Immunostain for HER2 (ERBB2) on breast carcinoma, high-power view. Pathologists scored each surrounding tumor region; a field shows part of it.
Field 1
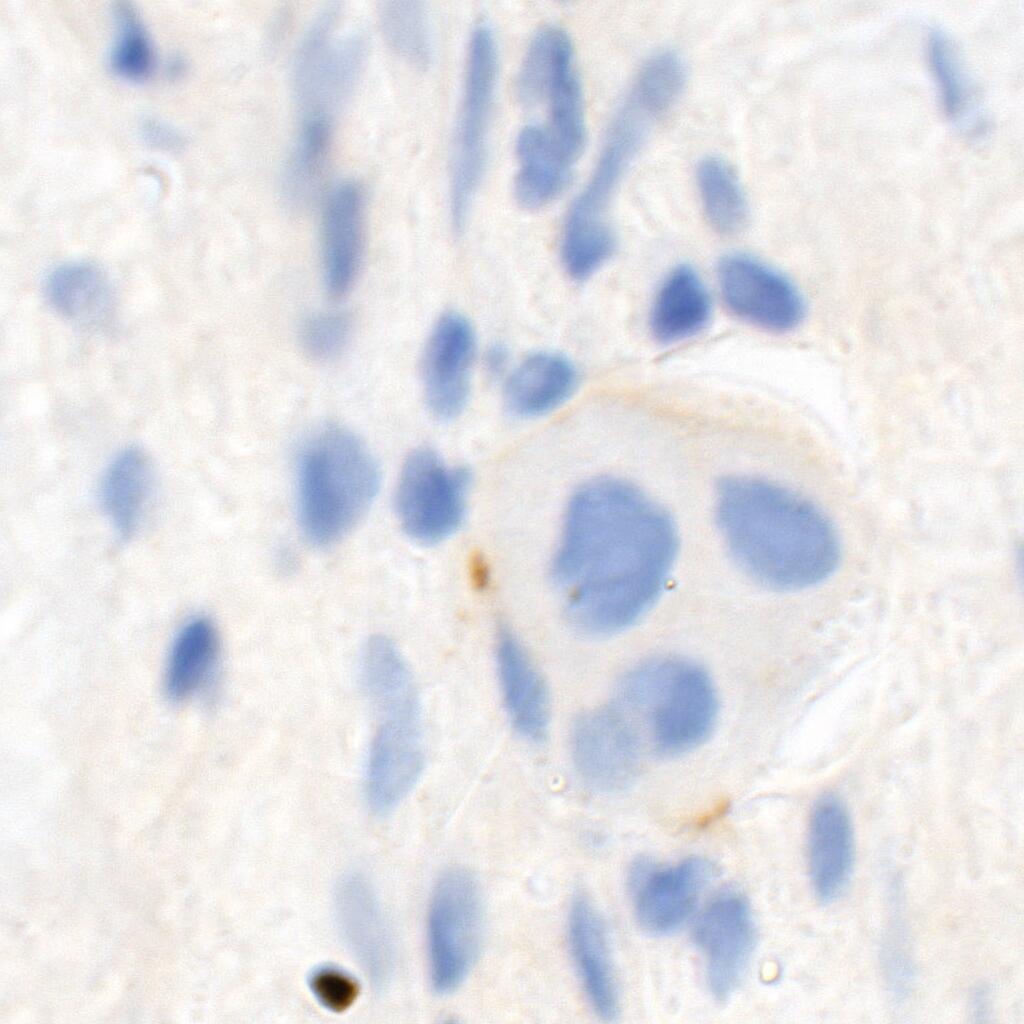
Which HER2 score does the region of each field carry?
HER2 score of the region: 0 (negative).
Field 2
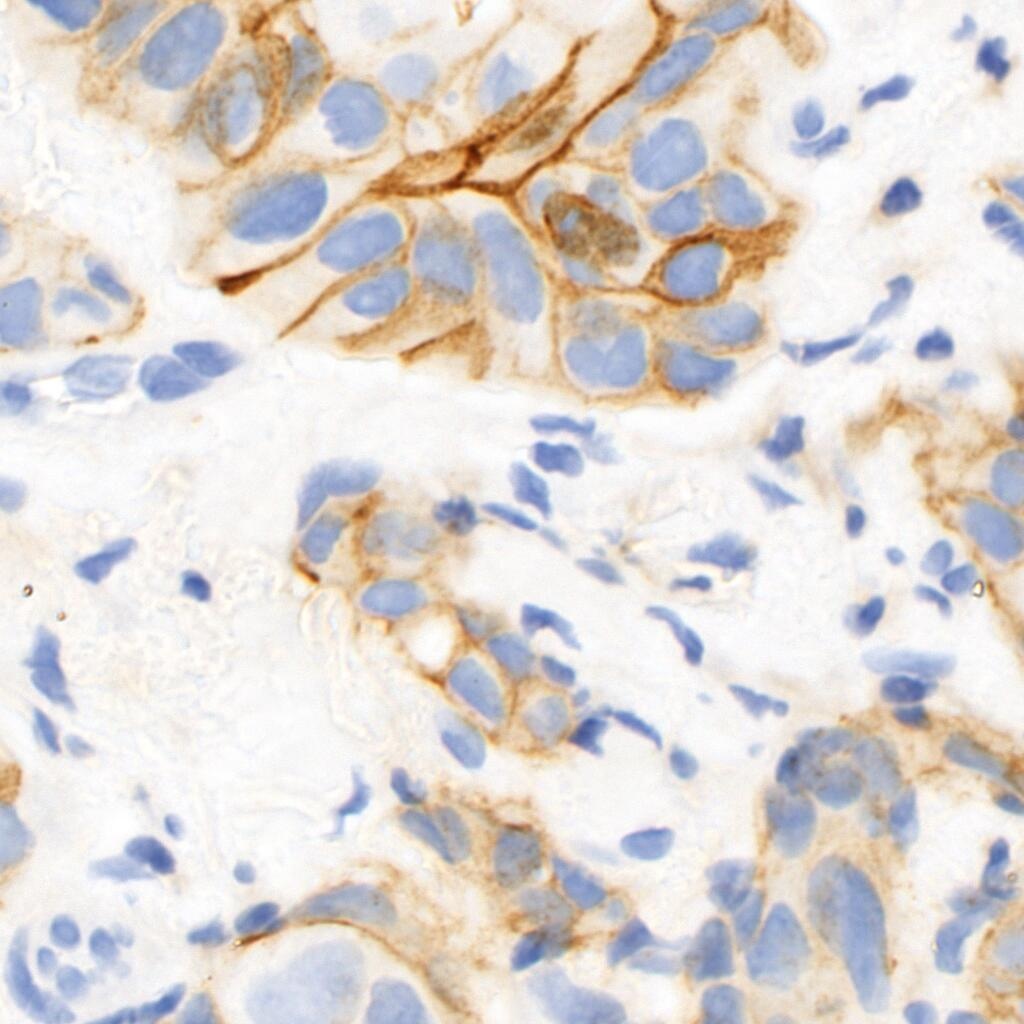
HER2 score of the region: 2+, equivocal.
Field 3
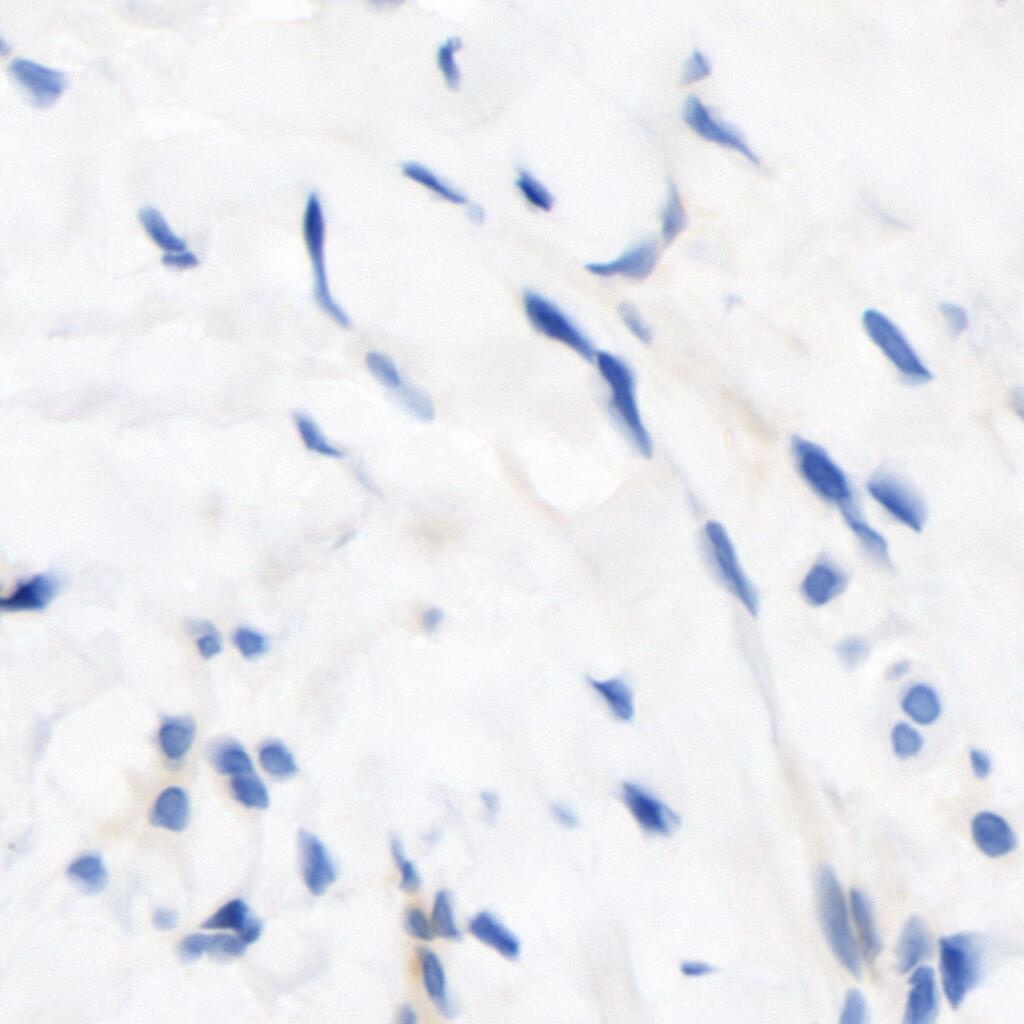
IHC score of the tumor region: 0 (negative).
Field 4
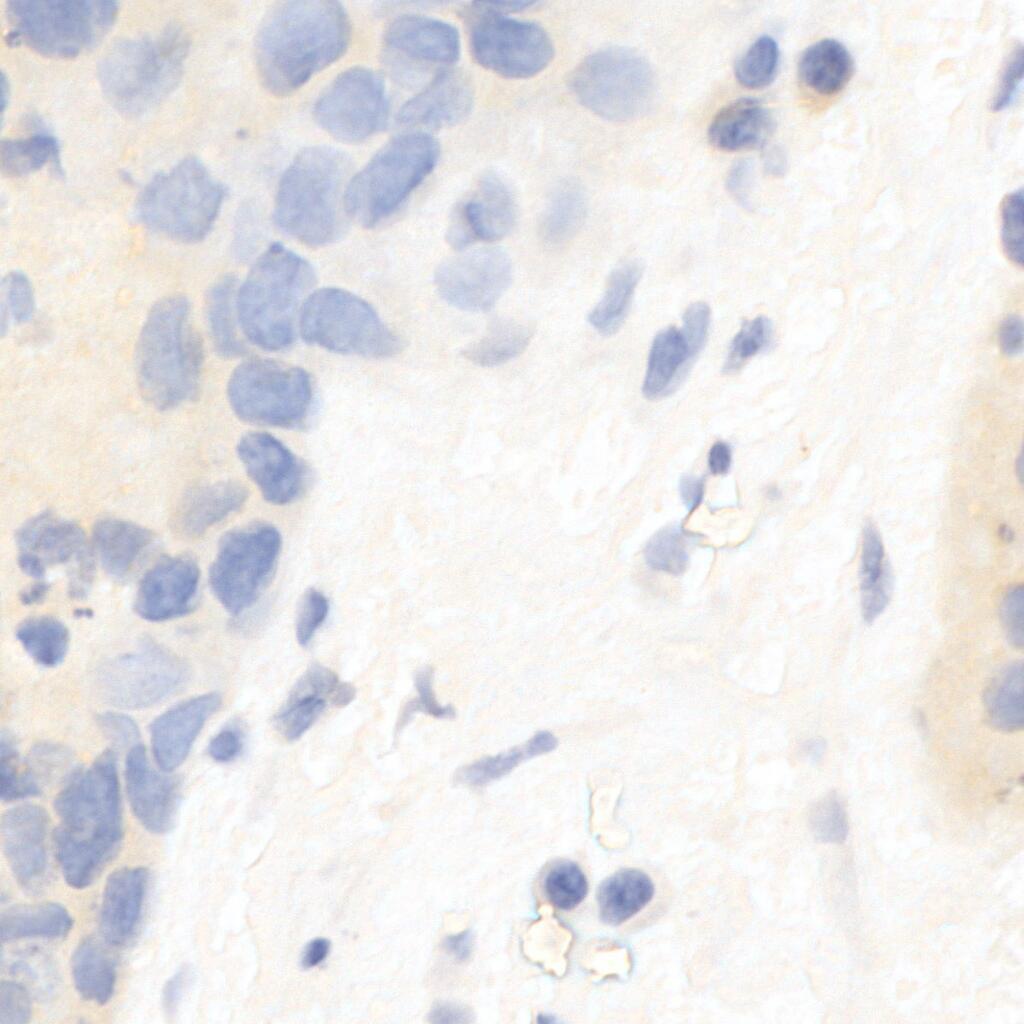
HER2 score of the region: 0 (negative).